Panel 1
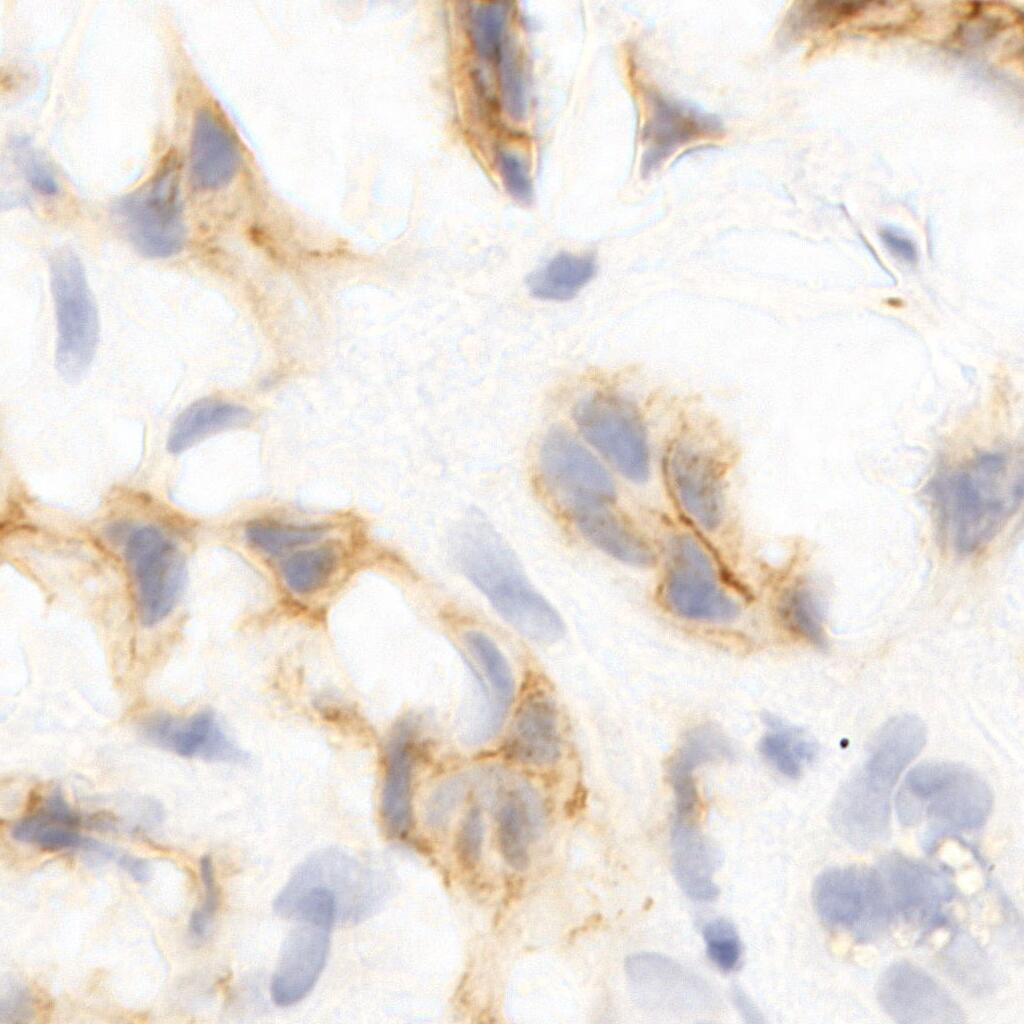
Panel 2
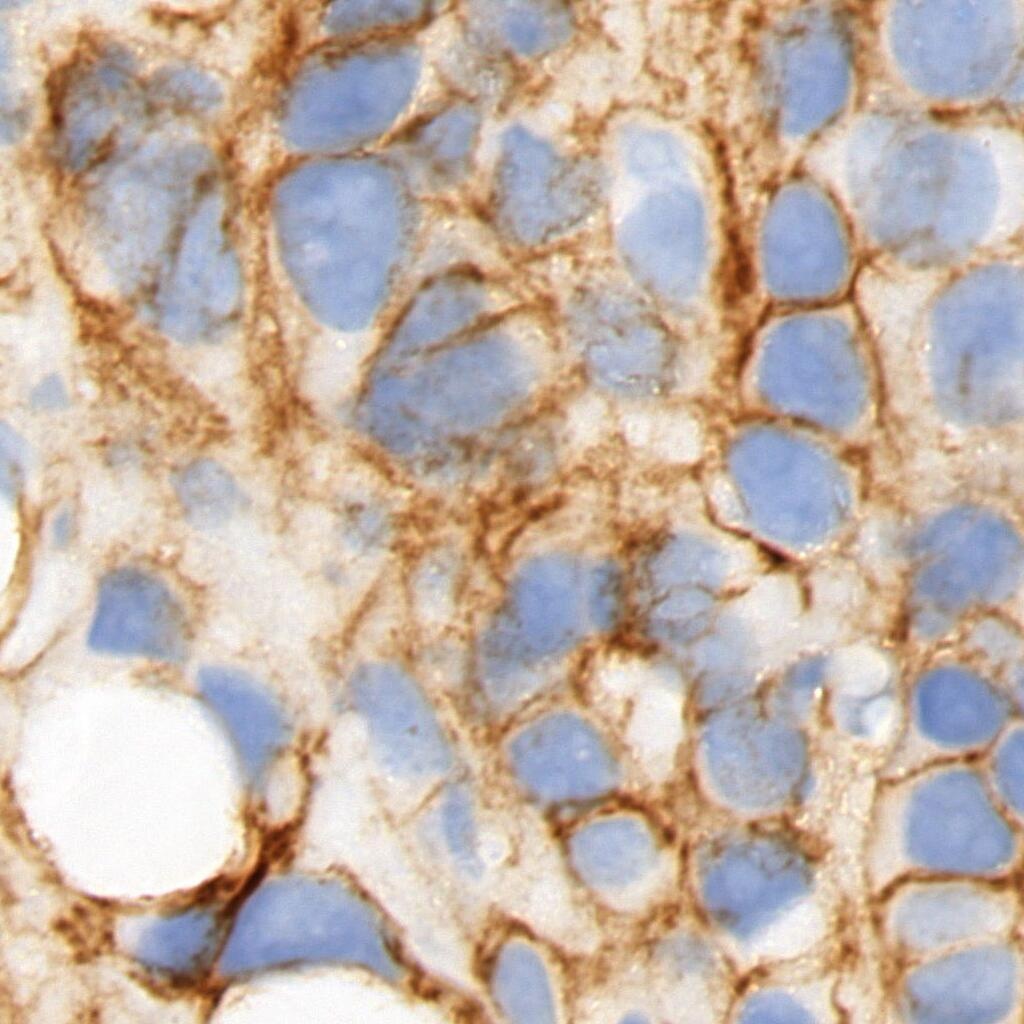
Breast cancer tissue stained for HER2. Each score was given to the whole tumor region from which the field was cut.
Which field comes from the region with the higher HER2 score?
The region of Panel 2 (2+) scores higher than the region of Panel 1 (1+).
Panel 1: negative.
Panel 2: equivocal.